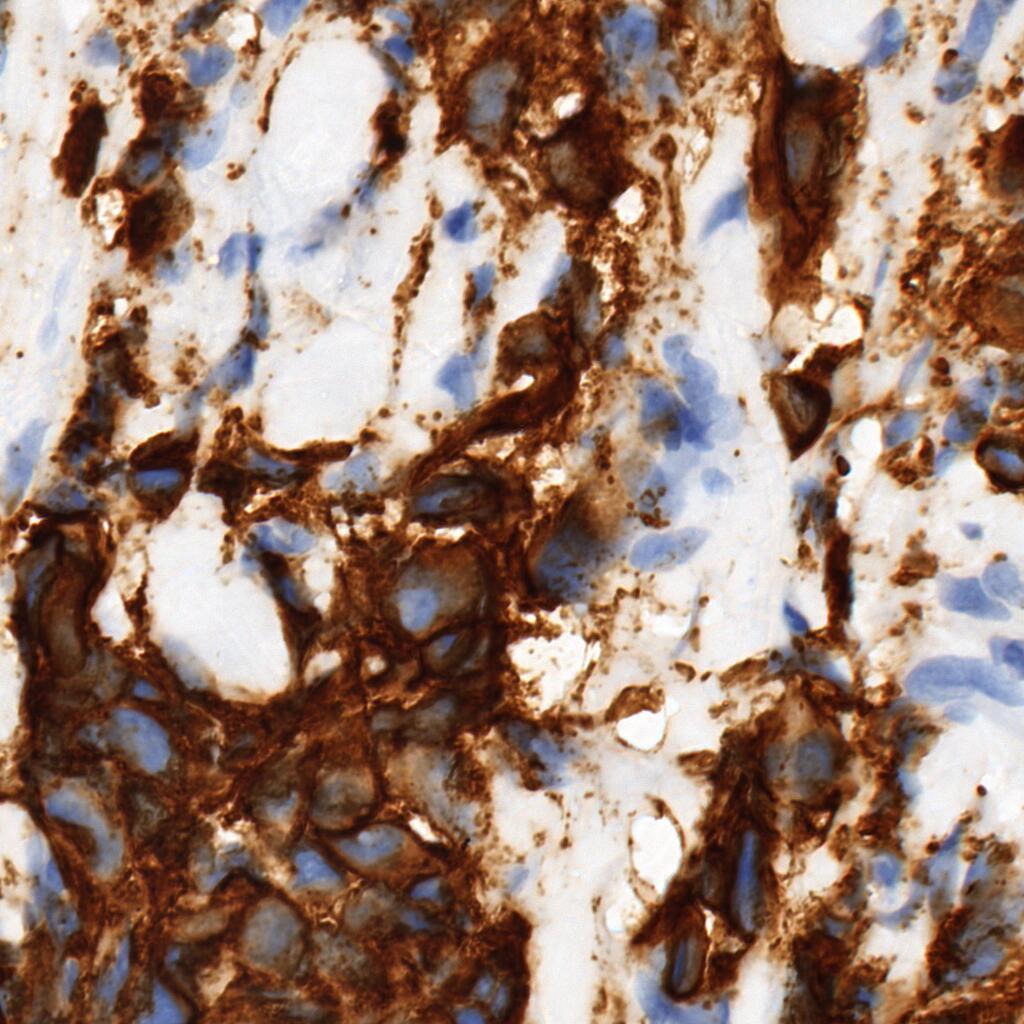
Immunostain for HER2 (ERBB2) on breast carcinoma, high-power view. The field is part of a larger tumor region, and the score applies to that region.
IHC score of the tumor region: 3+, positive.